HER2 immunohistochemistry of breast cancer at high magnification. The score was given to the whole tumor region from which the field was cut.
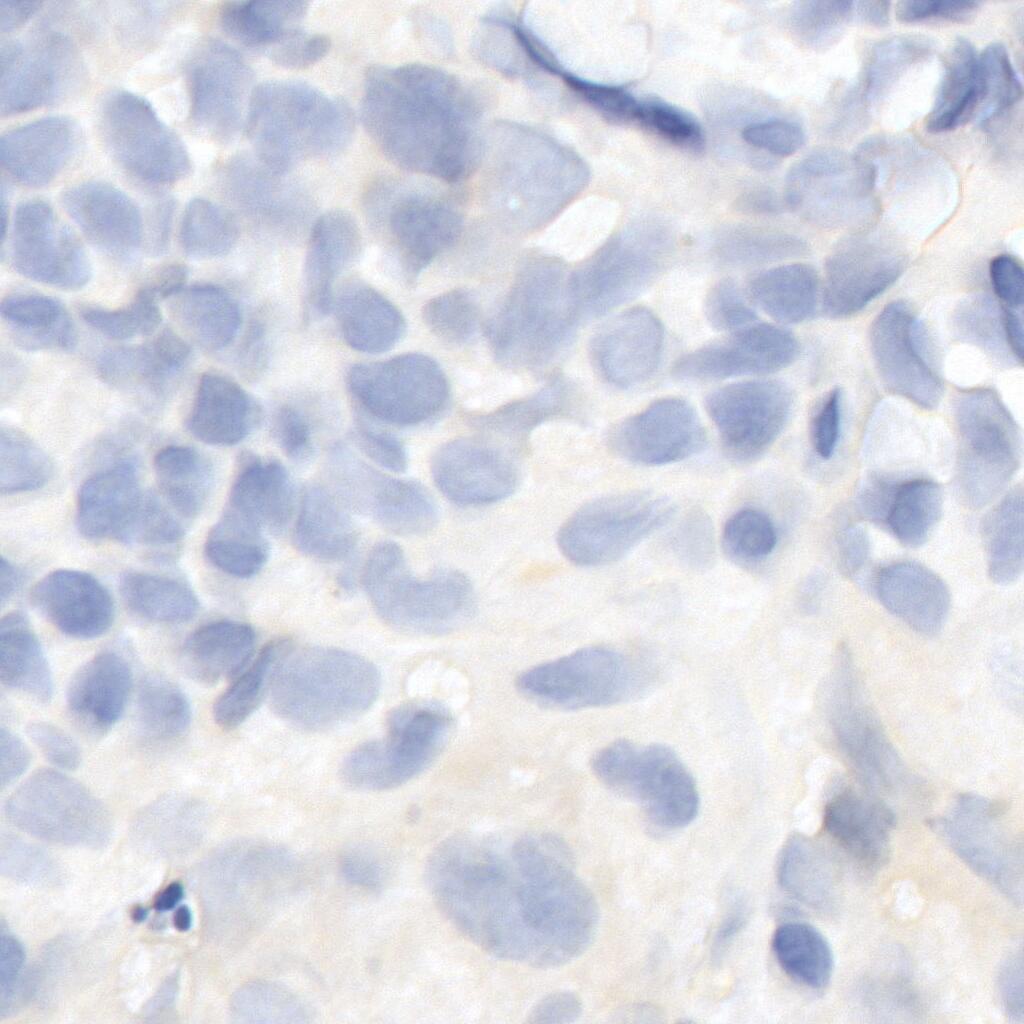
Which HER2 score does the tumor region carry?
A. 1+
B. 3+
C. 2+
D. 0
D. 0